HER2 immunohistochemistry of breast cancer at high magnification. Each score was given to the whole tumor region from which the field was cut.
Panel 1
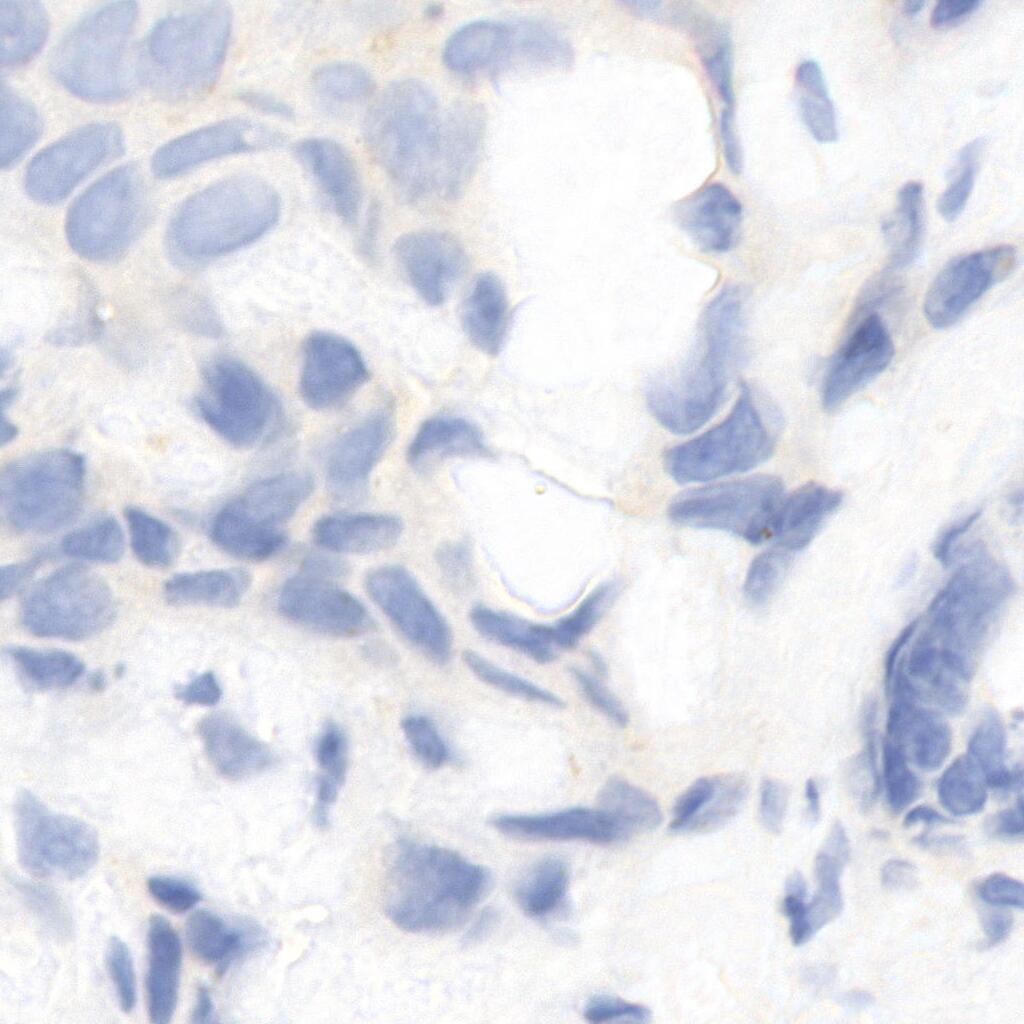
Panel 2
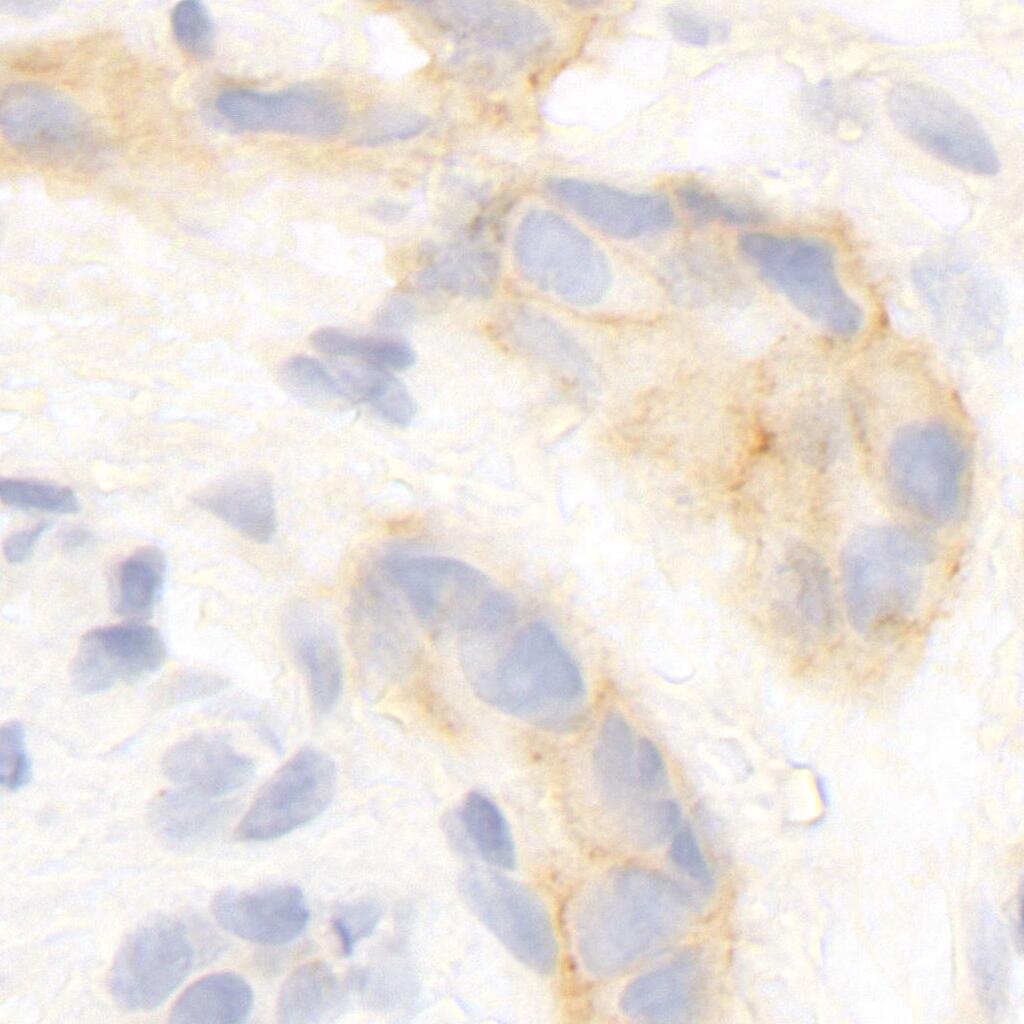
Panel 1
IHC score of the tumor region: 0
Interpretation: negative
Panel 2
HER2 score of the region: 1+
Interpretation: negative